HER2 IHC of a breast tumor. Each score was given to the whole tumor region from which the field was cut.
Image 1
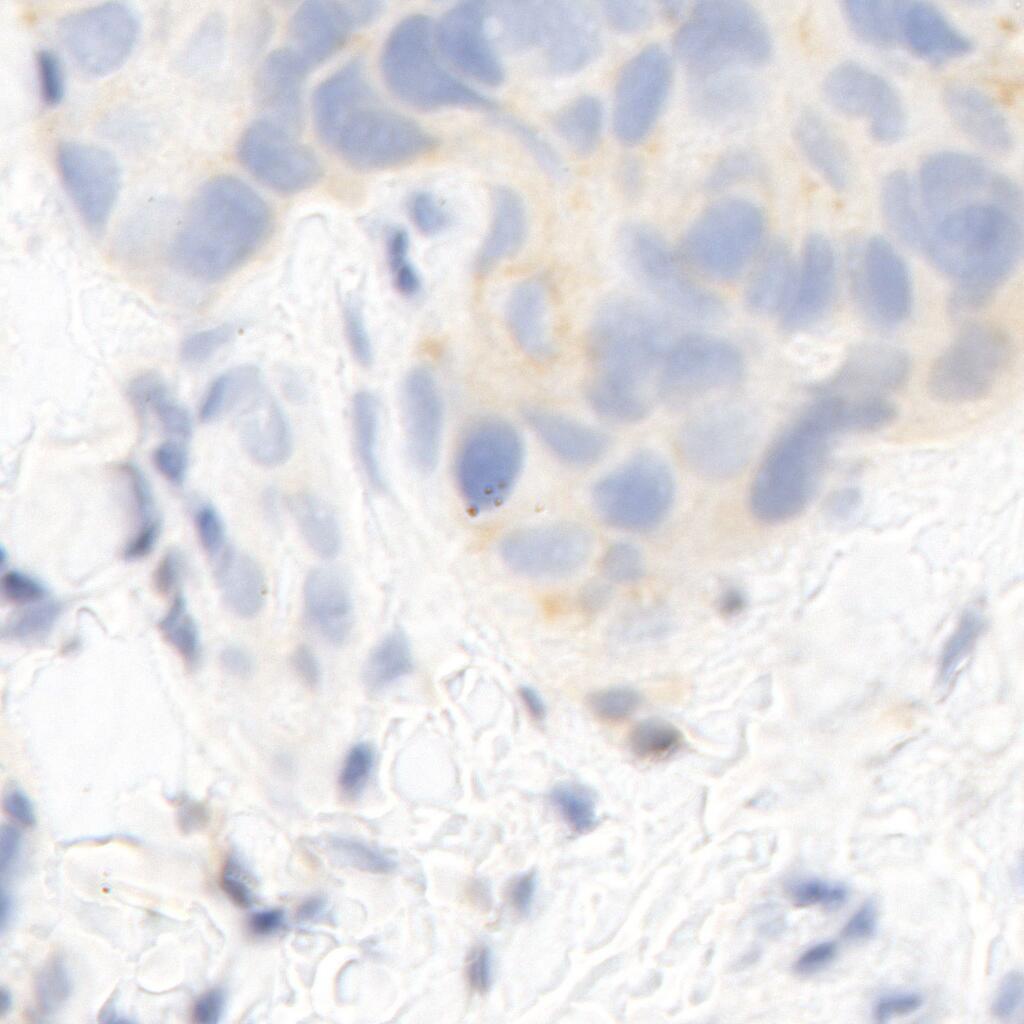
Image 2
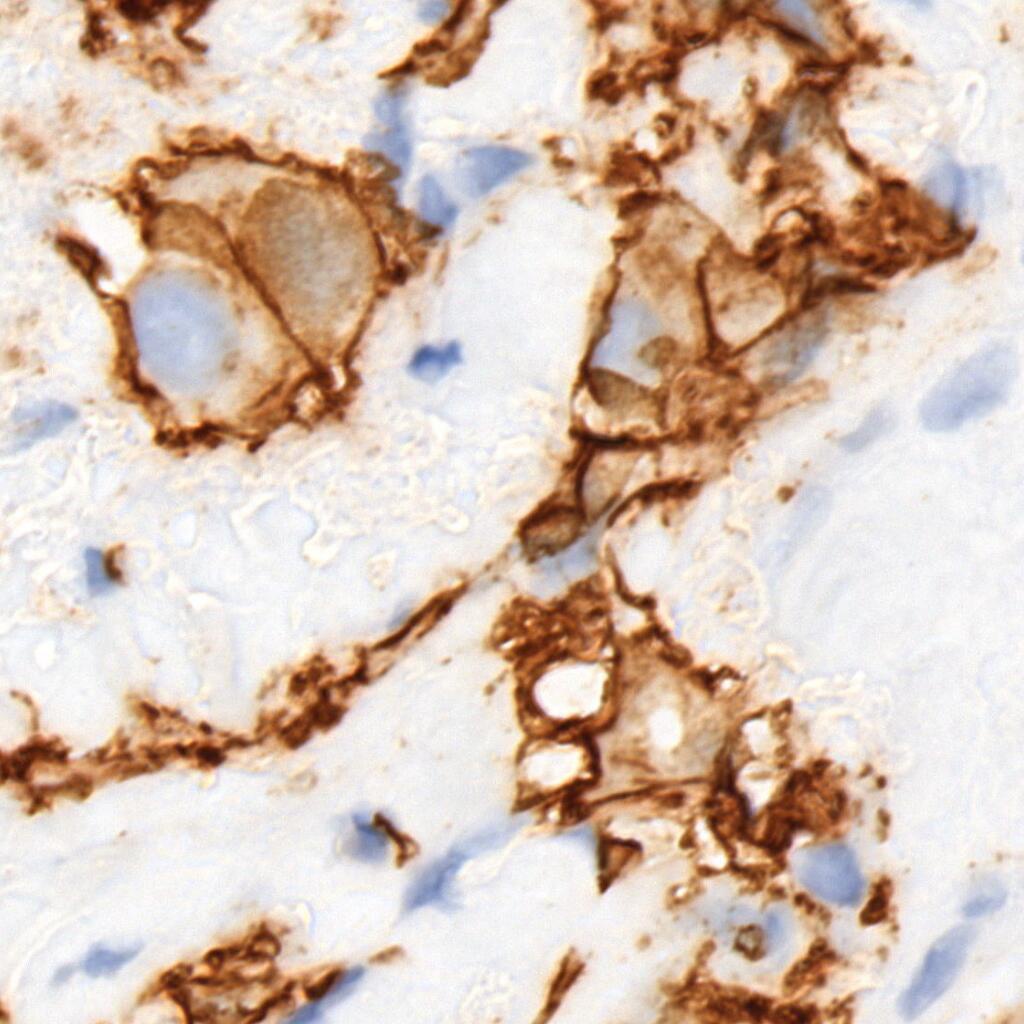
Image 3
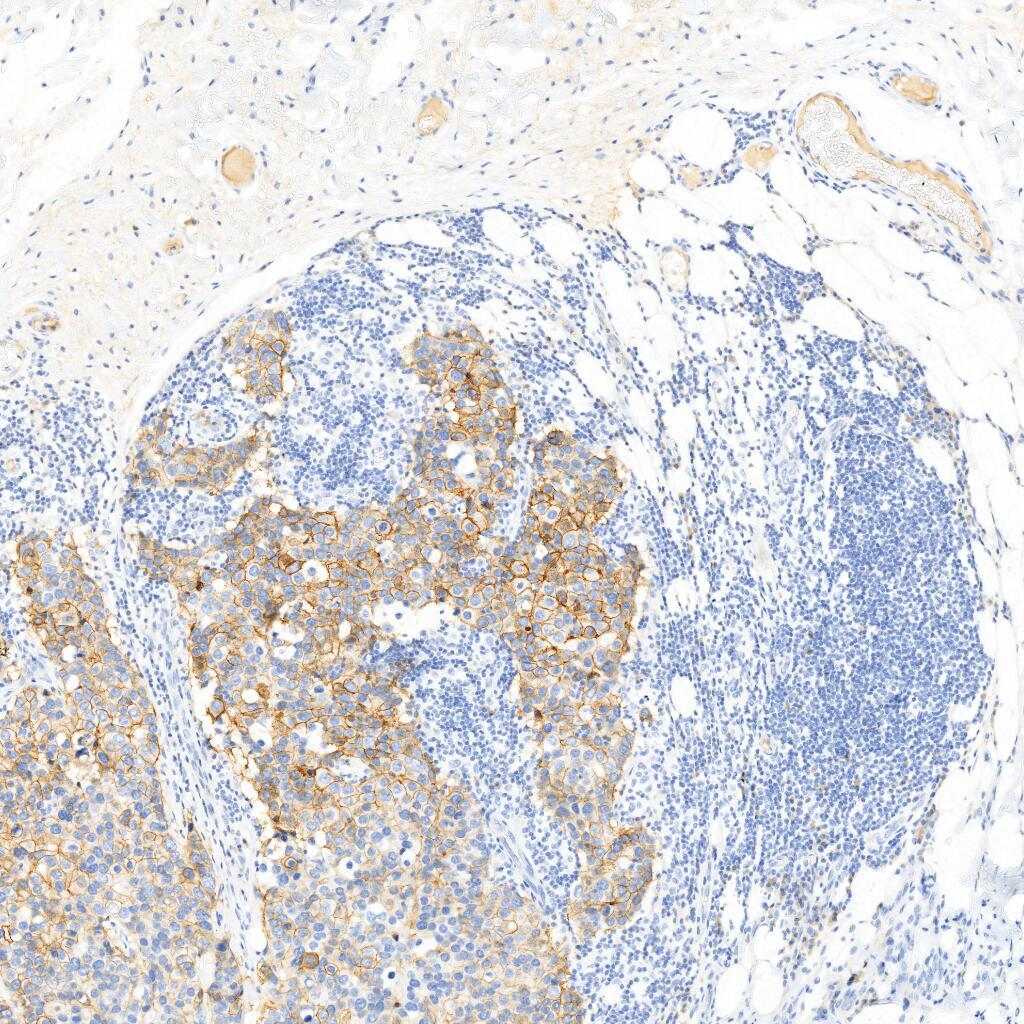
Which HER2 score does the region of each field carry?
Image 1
Region's HER2 IHC score: 0, negative.
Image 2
The region scores 3+, which is positive.
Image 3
IHC score of the tumor region: 2+, equivocal. This score means weak to moderate complete membrane staining in more than 10% of tumor cells.